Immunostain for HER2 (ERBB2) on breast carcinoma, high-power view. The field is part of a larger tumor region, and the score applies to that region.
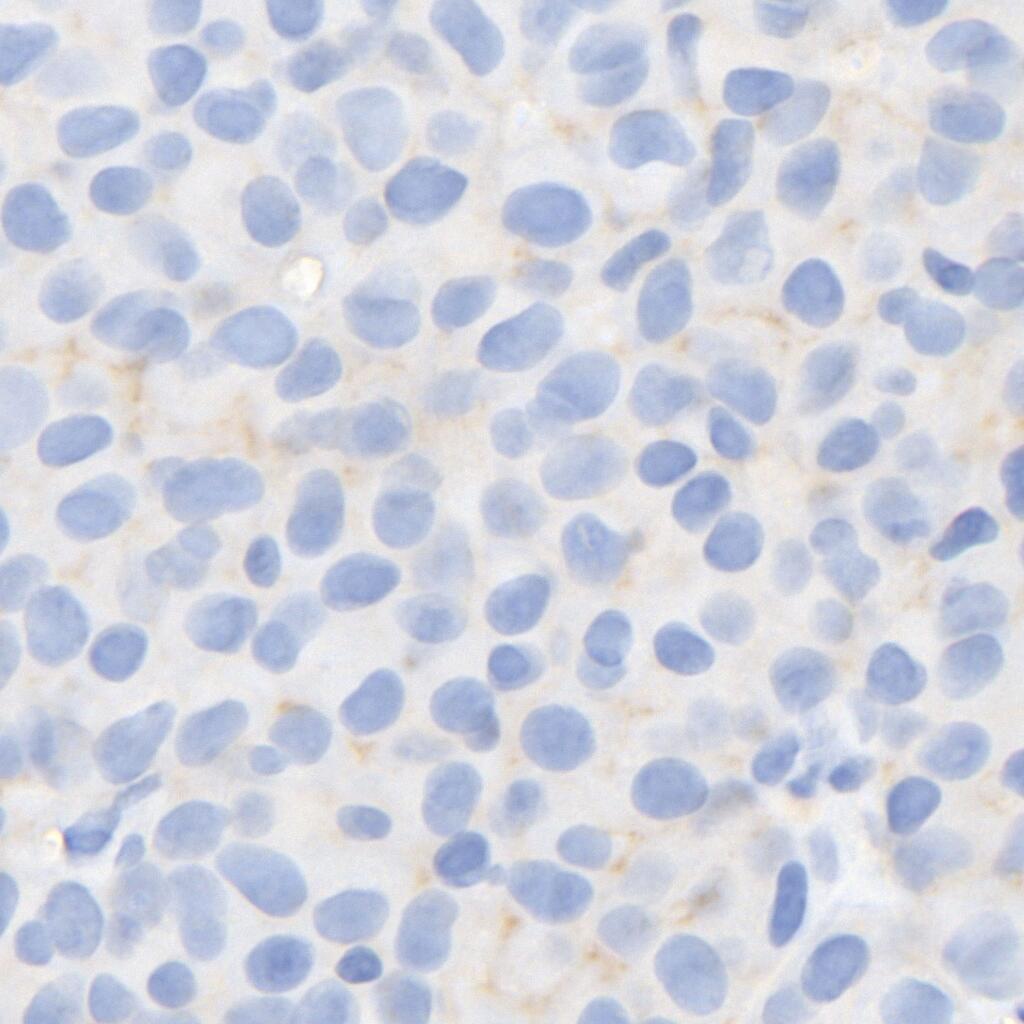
The region scores 0, which is negative.